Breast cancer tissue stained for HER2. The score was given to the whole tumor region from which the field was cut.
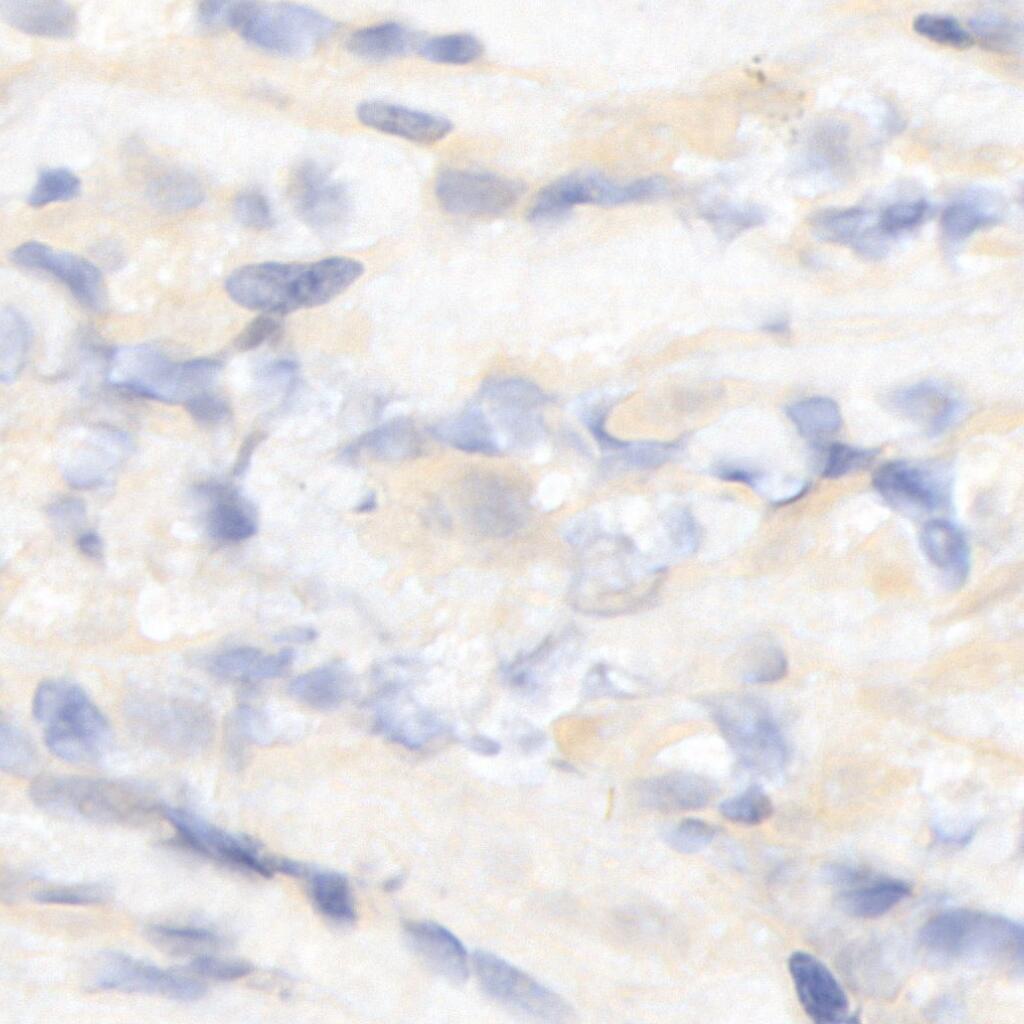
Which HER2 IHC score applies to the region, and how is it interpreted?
HER2 score of the region: 0 (negative).